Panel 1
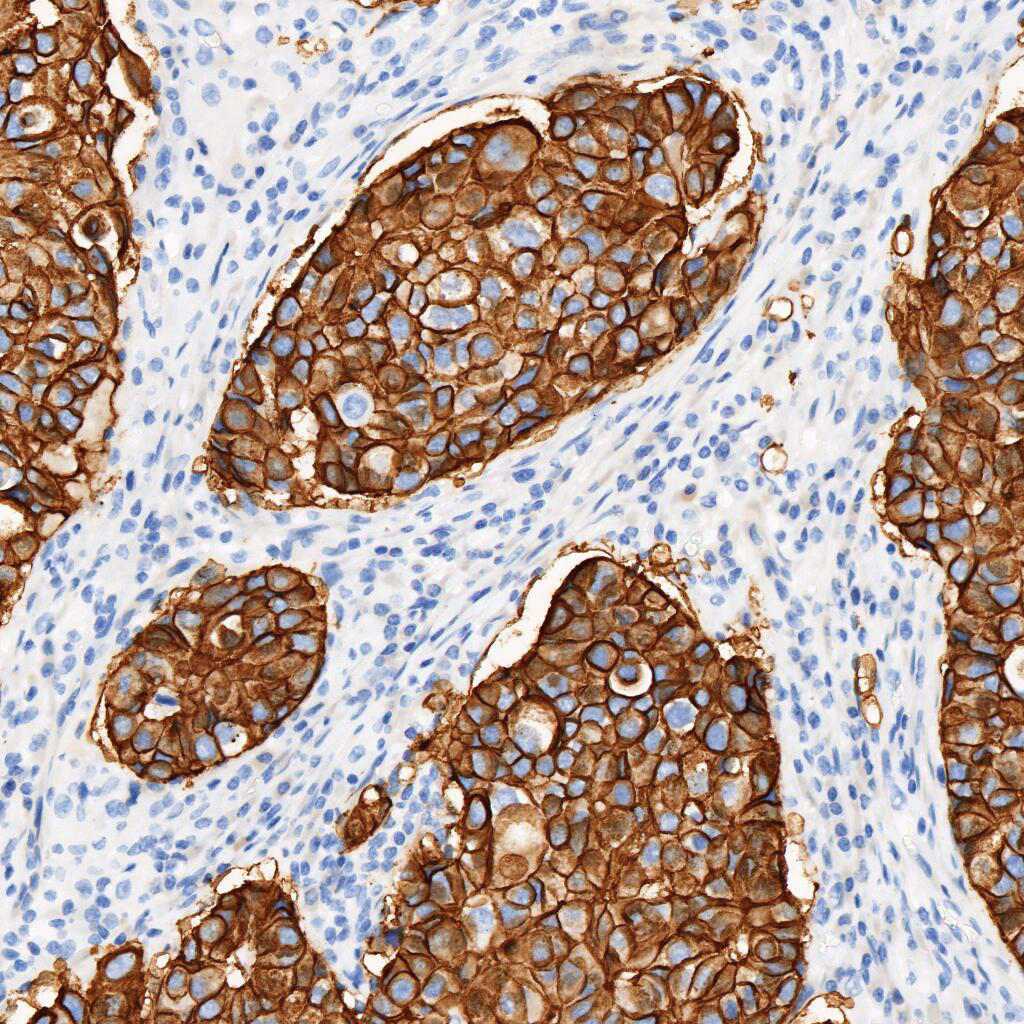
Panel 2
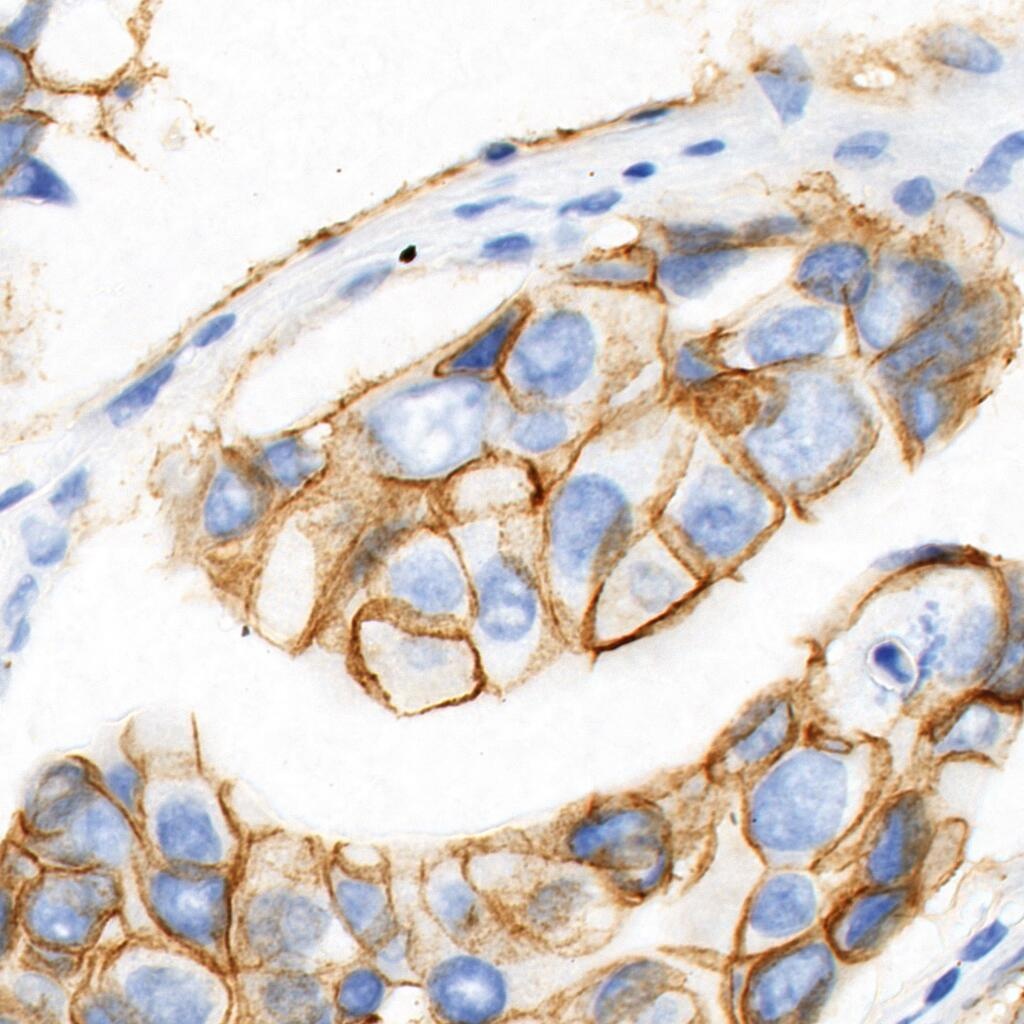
HER2 IHC of a breast tumor.
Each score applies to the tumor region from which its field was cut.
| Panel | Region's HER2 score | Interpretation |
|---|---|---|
| 1 | 3+ | positive |
| 2 | 2+ | equivocal |